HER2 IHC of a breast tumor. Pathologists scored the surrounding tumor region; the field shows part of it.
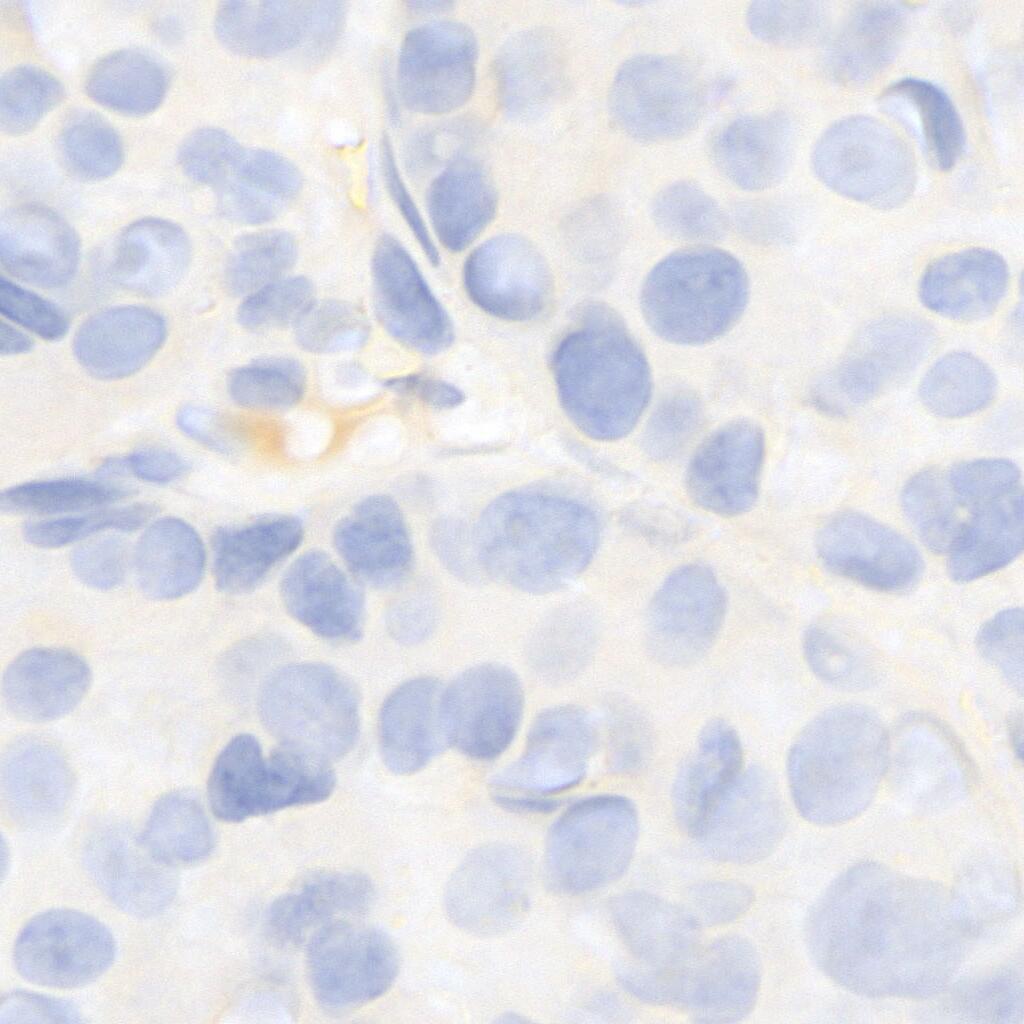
HER2 score of the region: 0
Interpretation: negative